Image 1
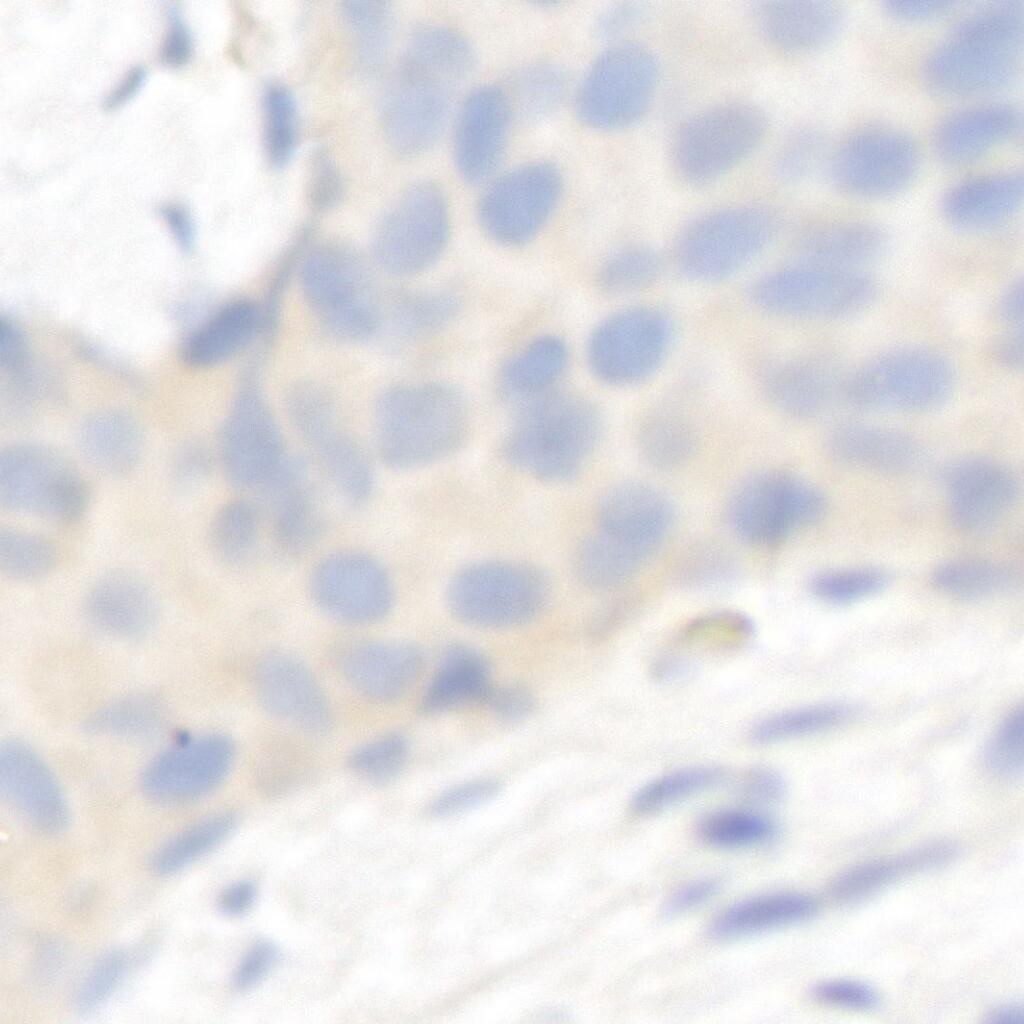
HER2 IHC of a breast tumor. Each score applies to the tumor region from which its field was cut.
Region's HER2 IHC score: 0
Interpretation: negative
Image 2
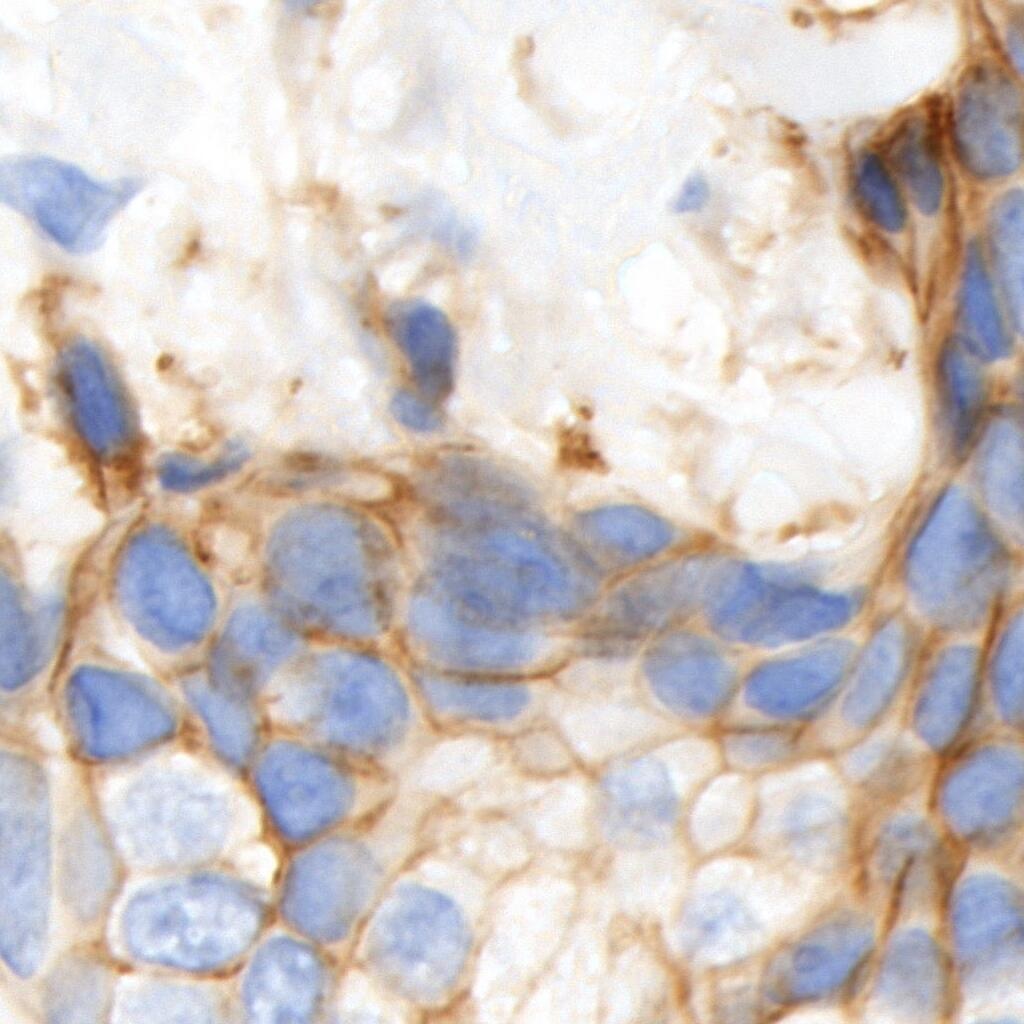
HER2 score of the region: 2+
Interpretation: equivocal